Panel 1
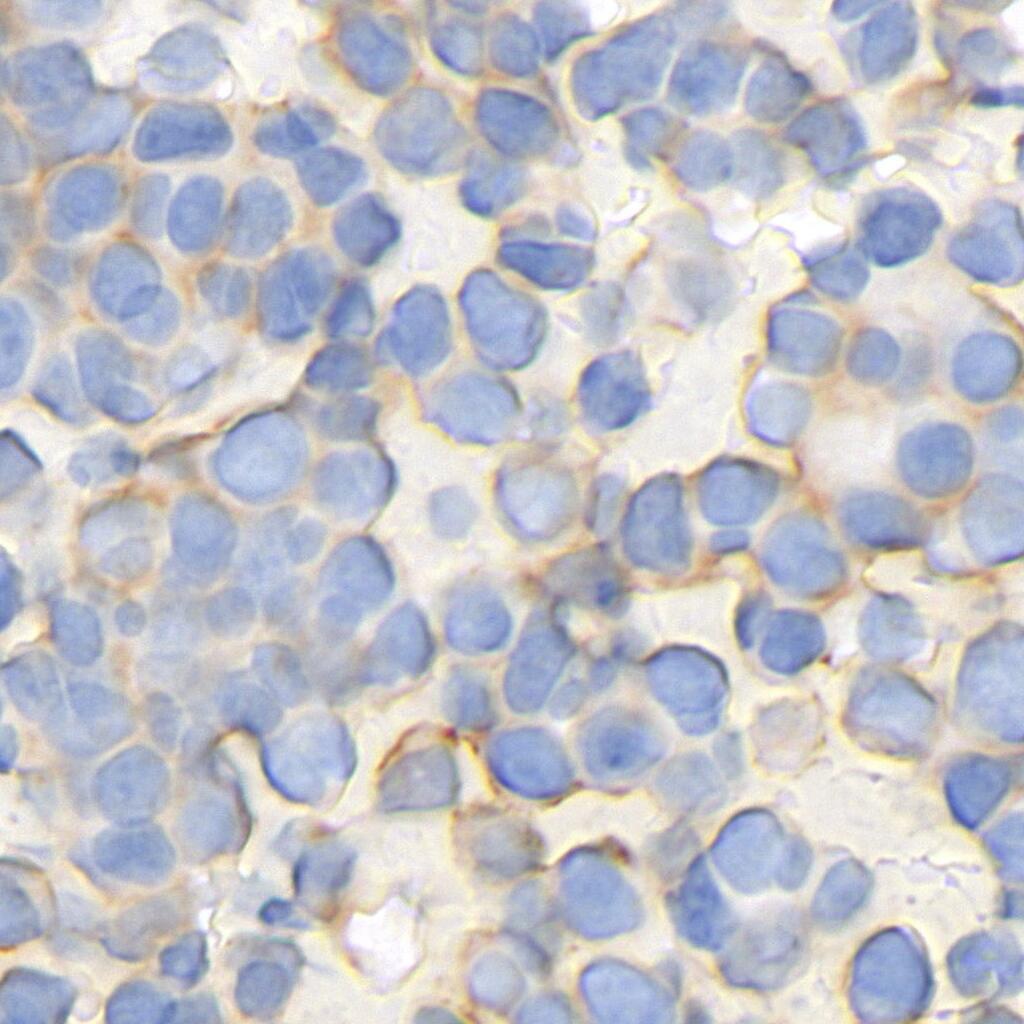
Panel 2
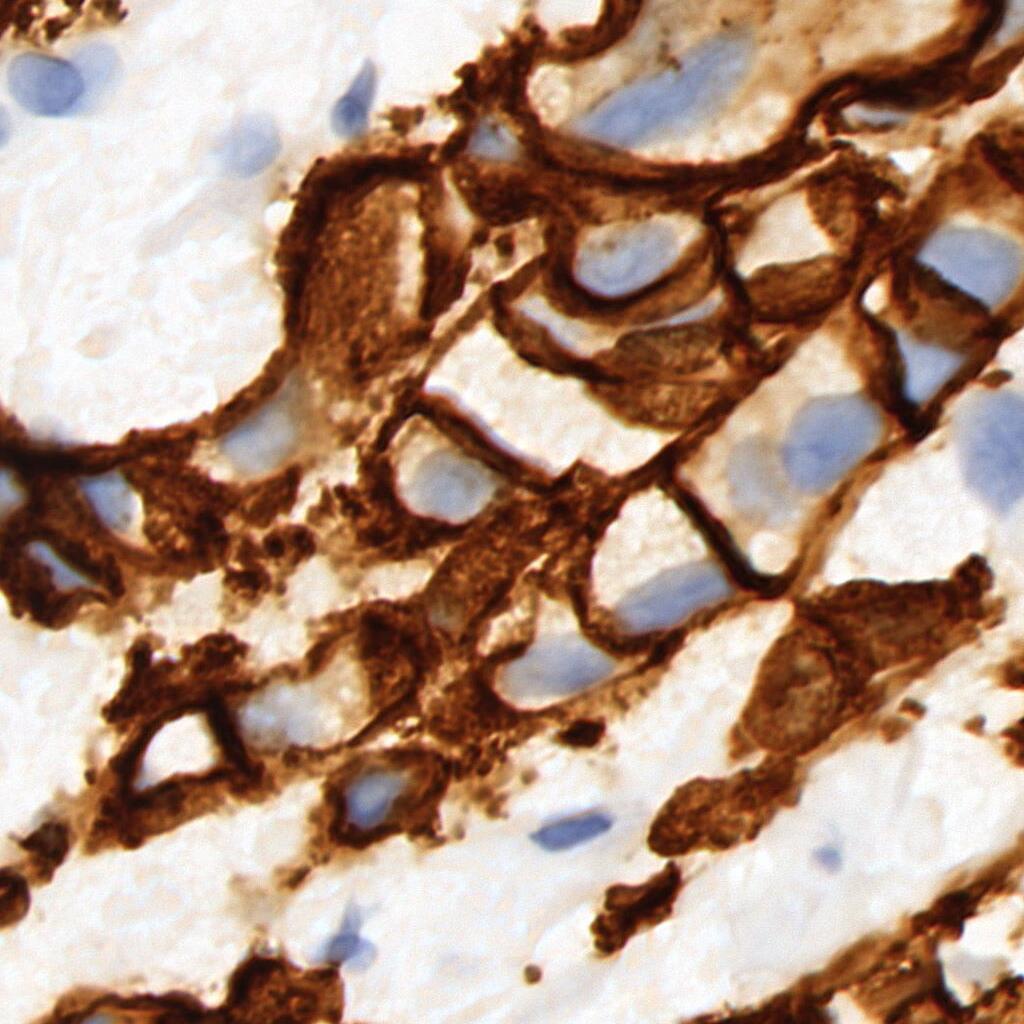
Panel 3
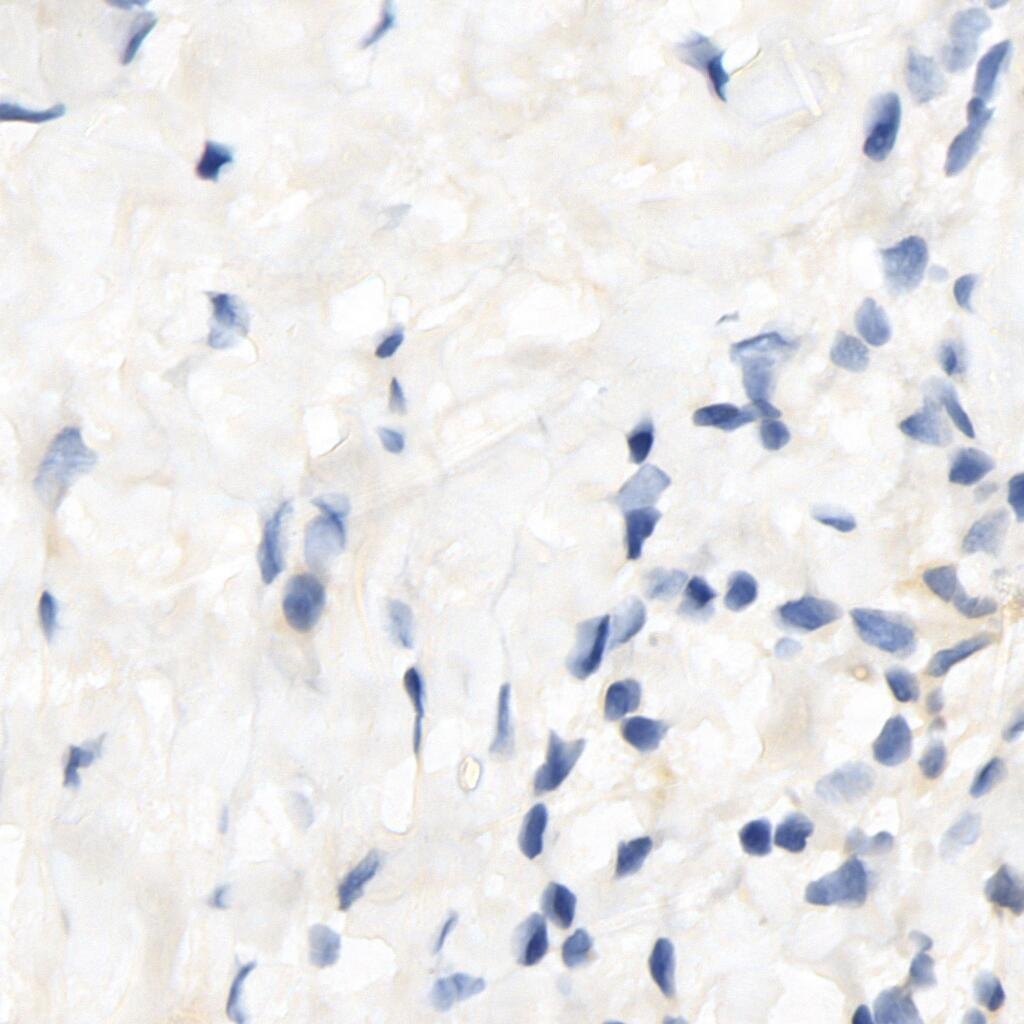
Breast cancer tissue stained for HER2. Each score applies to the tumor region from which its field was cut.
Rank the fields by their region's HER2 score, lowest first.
Panel 3 (0), Panel 1 (1+), Panel 2 (3+).
Panel 1: negative.
Panel 2: positive.
Panel 3: negative.